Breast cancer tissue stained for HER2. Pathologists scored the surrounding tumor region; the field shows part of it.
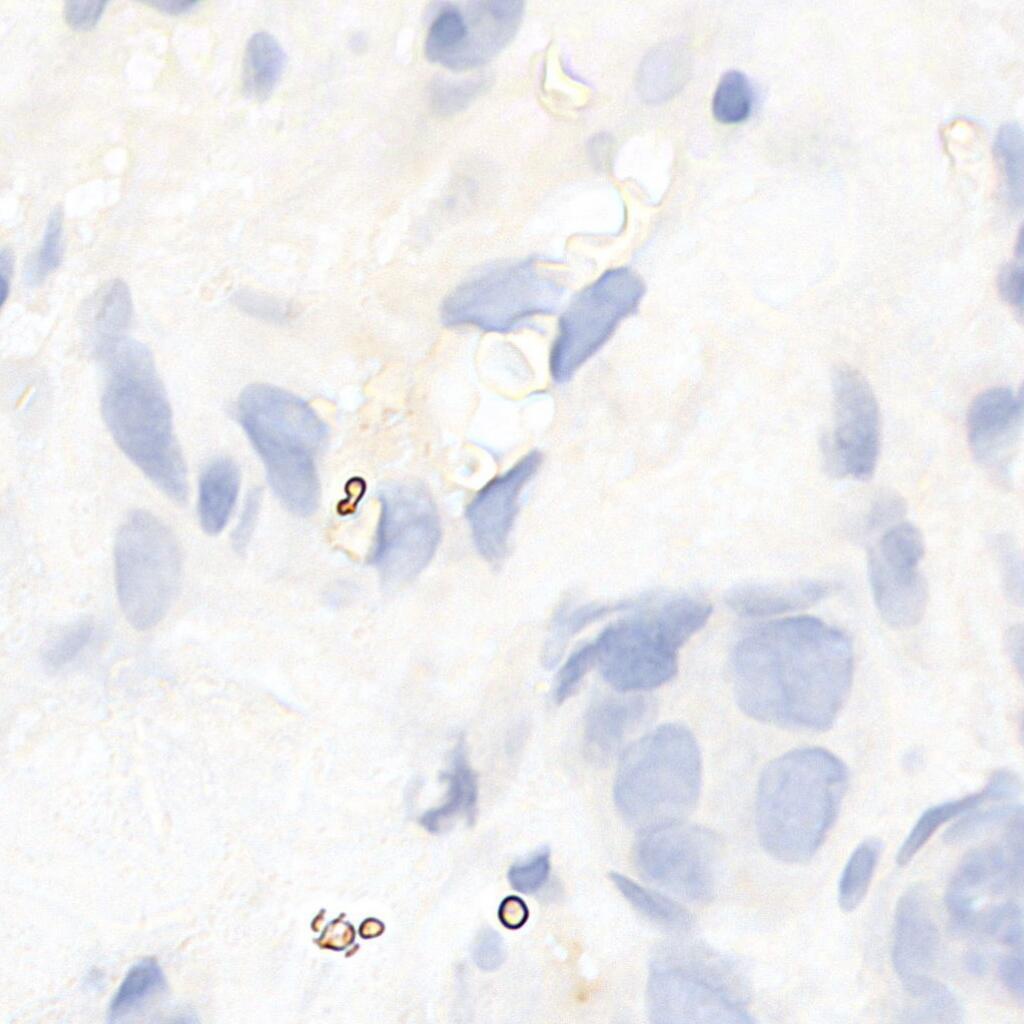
Region's HER2 IHC score: 0
Interpretation: negative